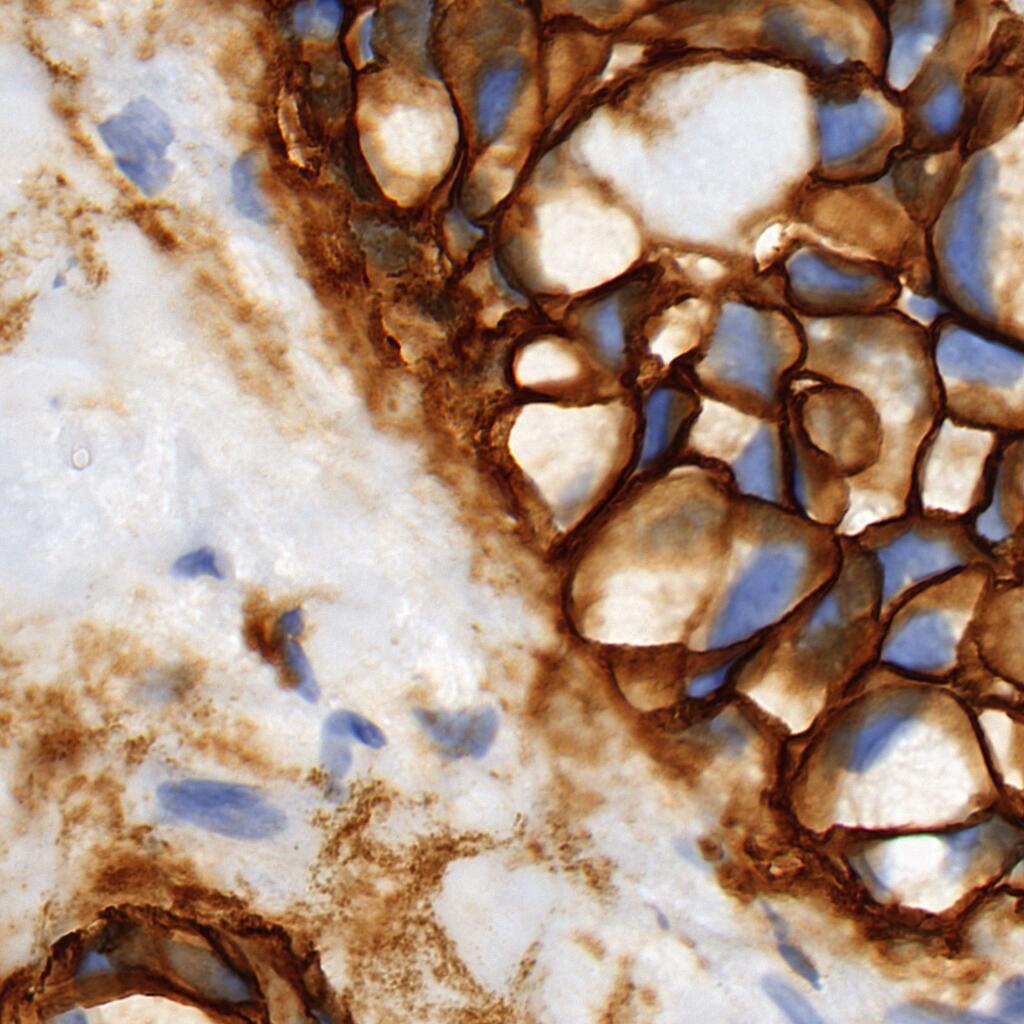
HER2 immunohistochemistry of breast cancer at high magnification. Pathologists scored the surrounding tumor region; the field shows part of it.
HER2 score of the region: 3+
Interpretation: positive